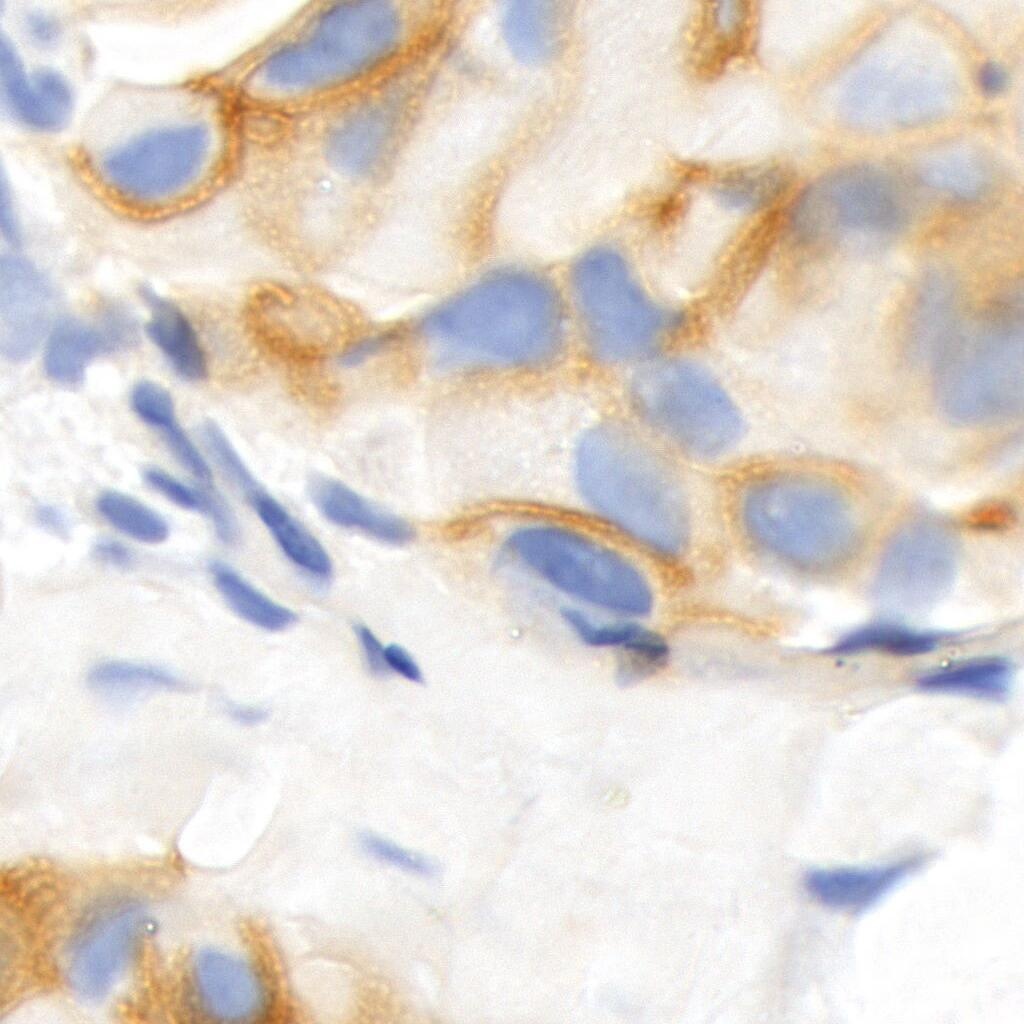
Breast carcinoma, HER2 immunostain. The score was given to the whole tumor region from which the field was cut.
HER2 score of the region: 2+, equivocal.